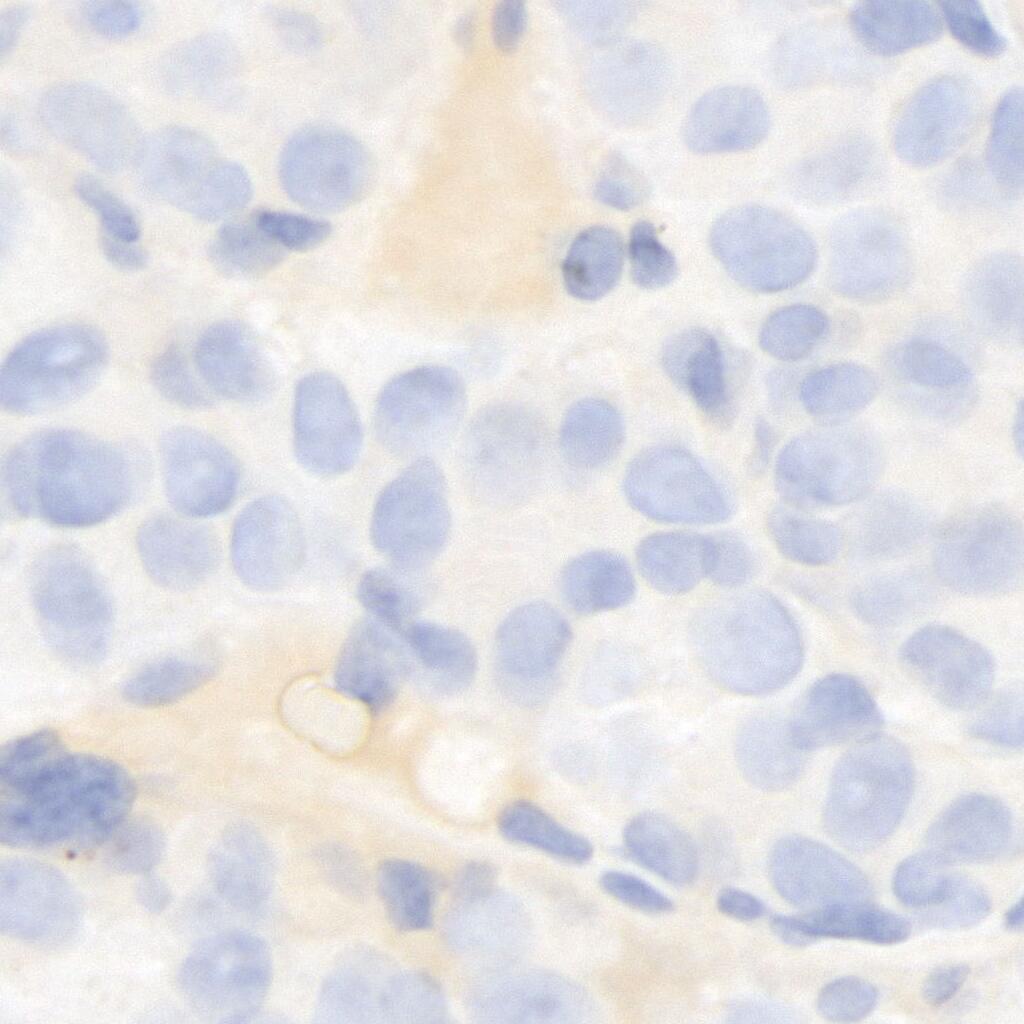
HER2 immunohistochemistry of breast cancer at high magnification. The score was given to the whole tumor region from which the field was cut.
IHC score of the tumor region: 0, negative.